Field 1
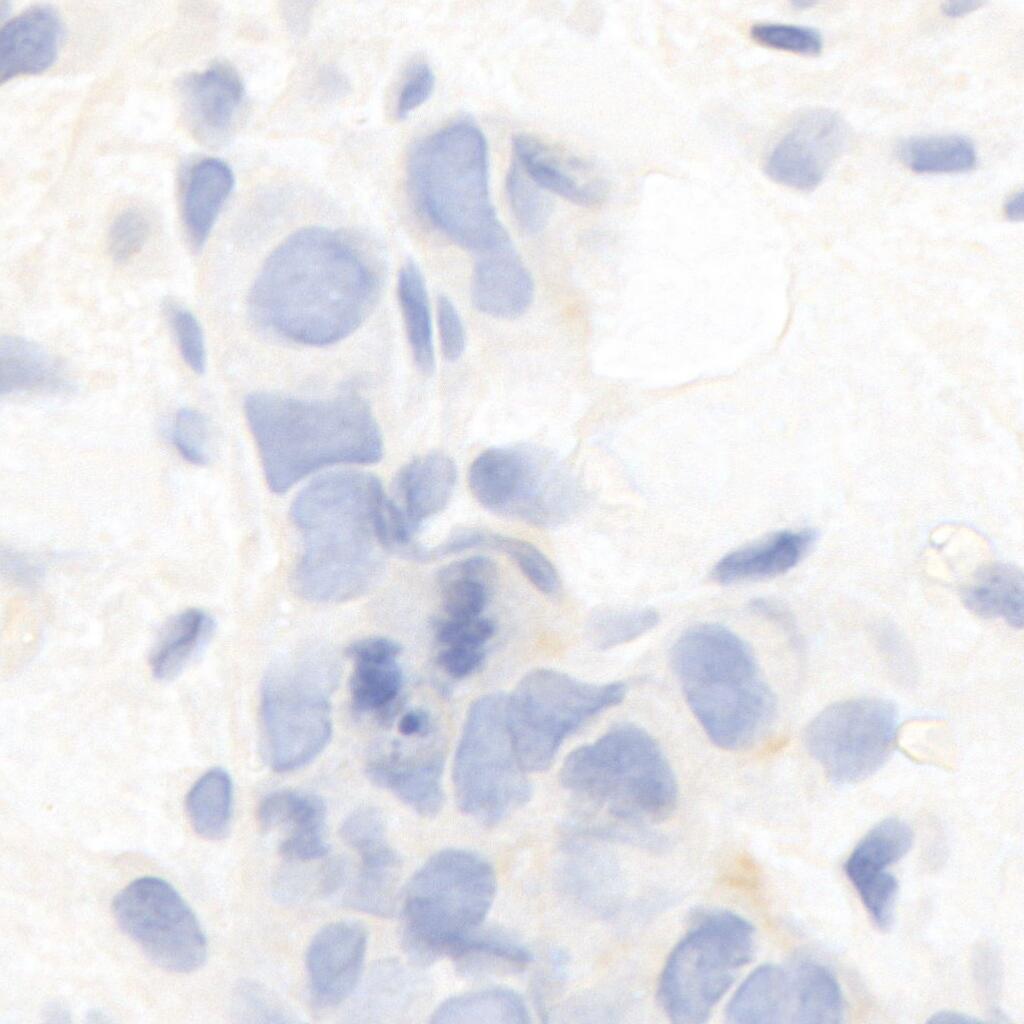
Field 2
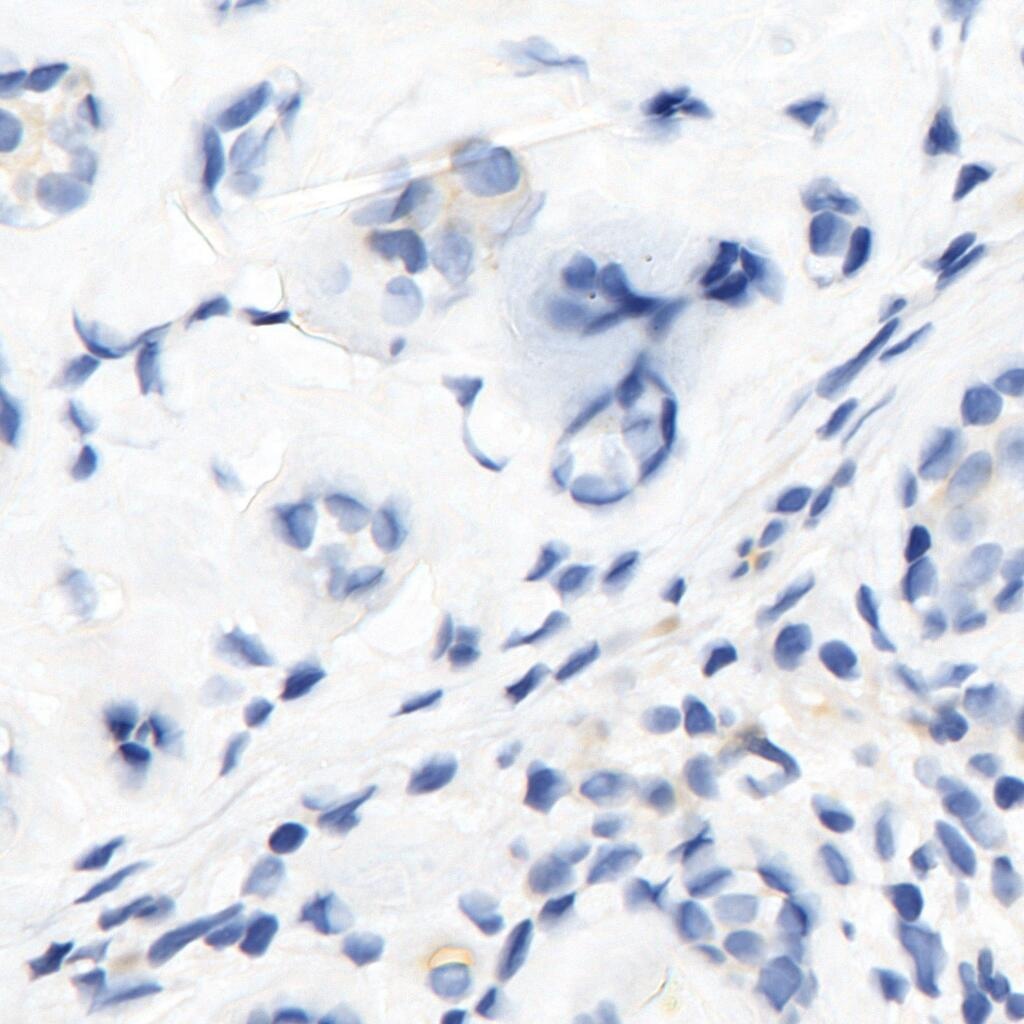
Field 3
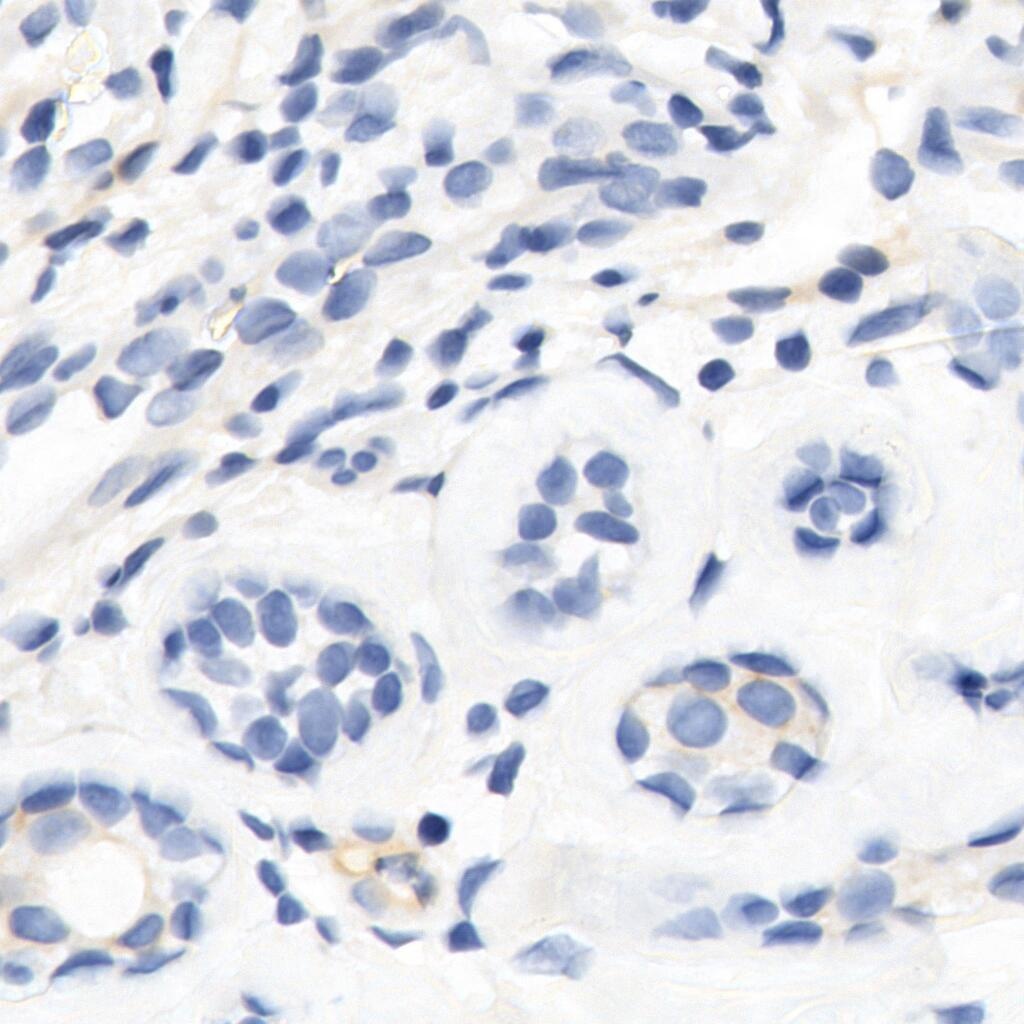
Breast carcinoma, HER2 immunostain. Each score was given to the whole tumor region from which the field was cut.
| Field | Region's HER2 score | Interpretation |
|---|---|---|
| 1 | 0 | negative |
| 2 | 0 | negative |
| 3 | 0 | negative |